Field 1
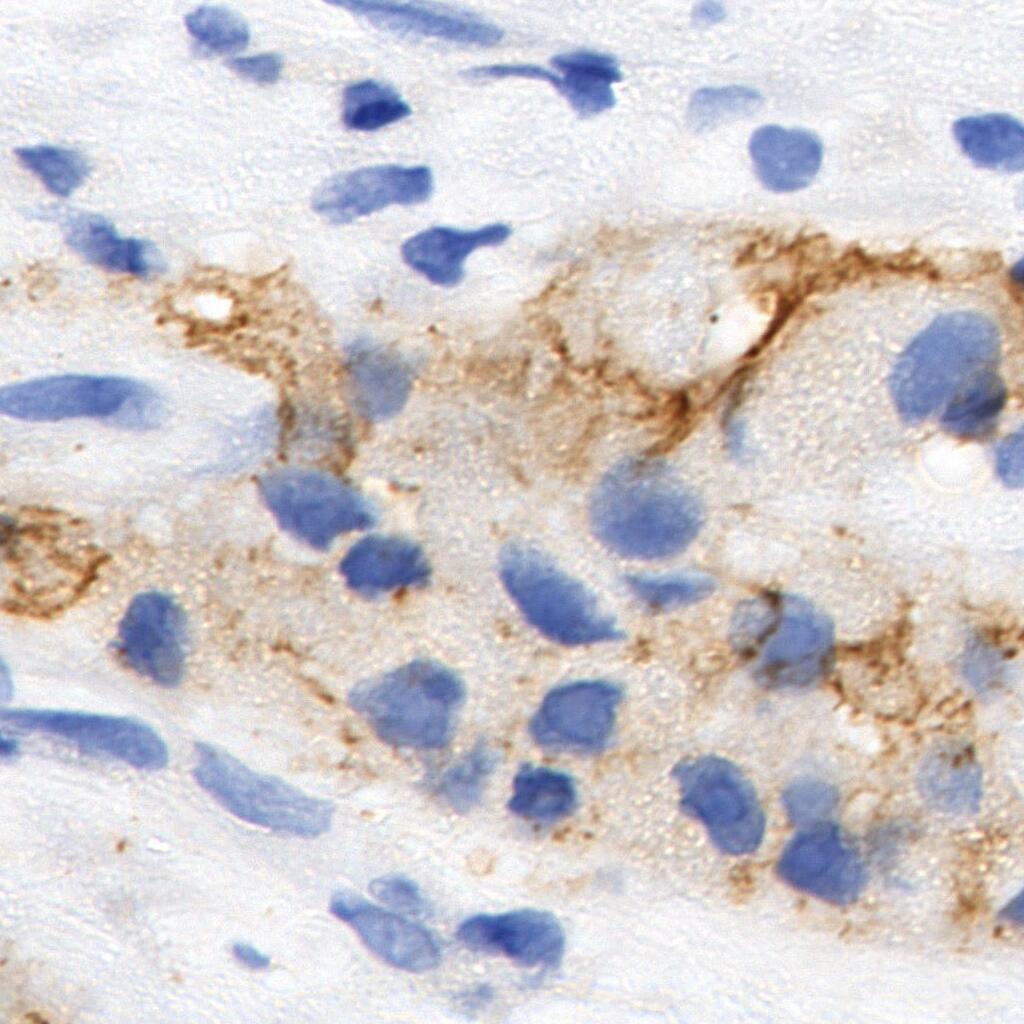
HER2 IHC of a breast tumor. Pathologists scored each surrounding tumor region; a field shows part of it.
HER2 score of the region: 2+
Interpretation: equivocal
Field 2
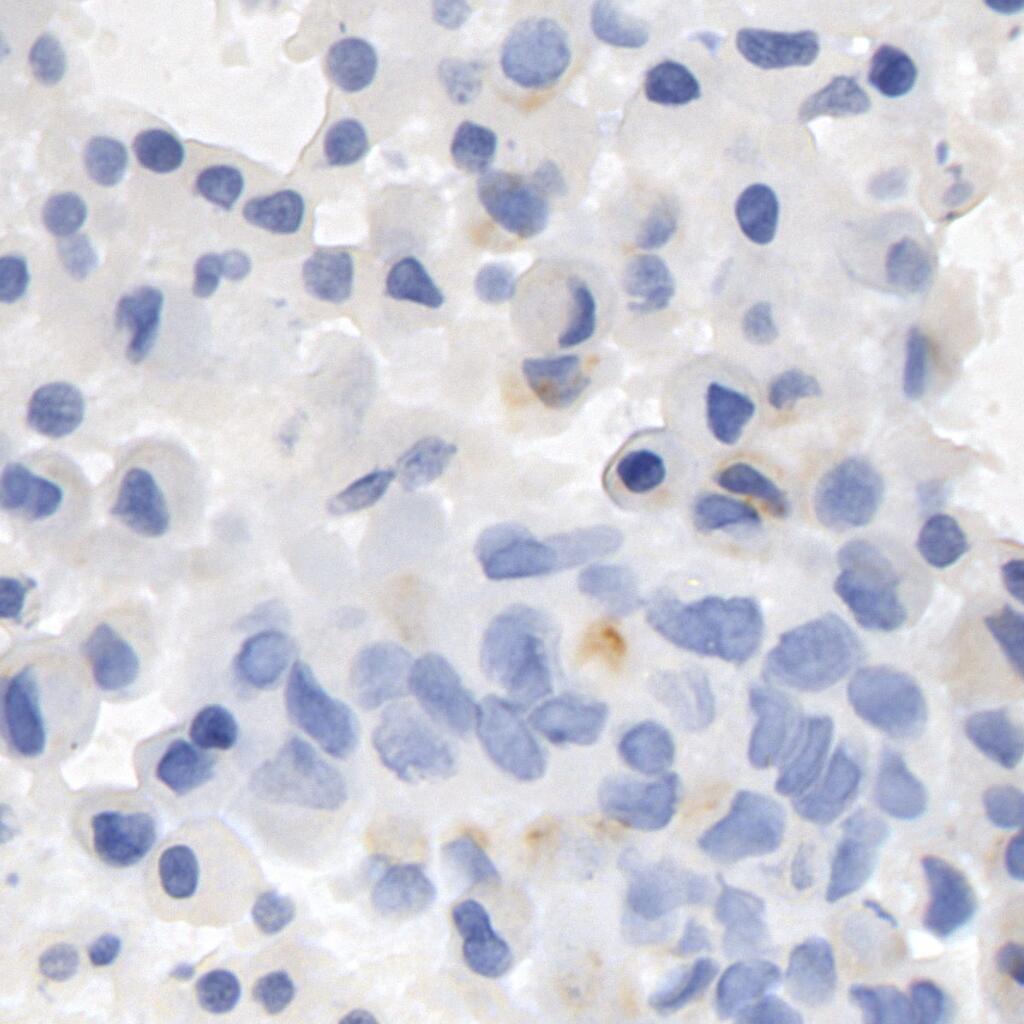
HER2 score of the region: 0
Interpretation: negative
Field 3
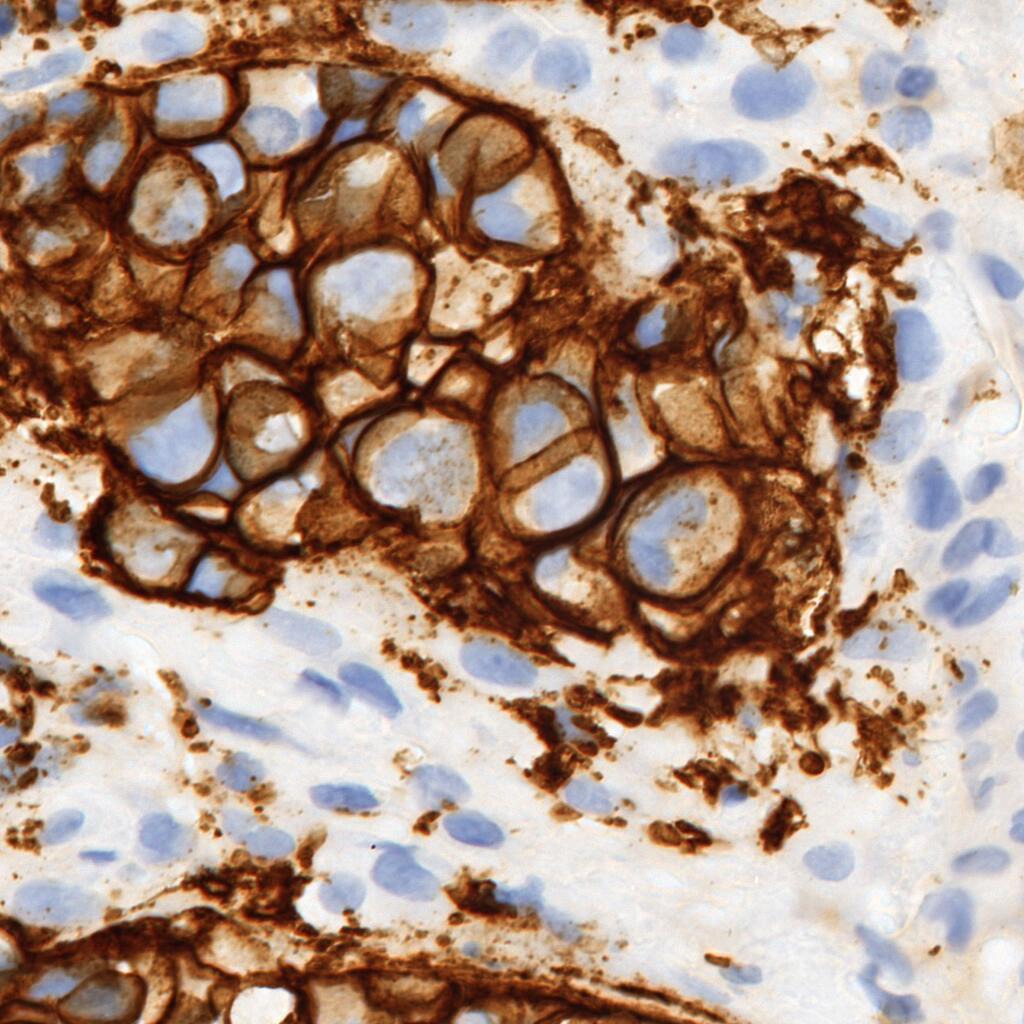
Region's HER2 IHC score: 3+
Interpretation: positive